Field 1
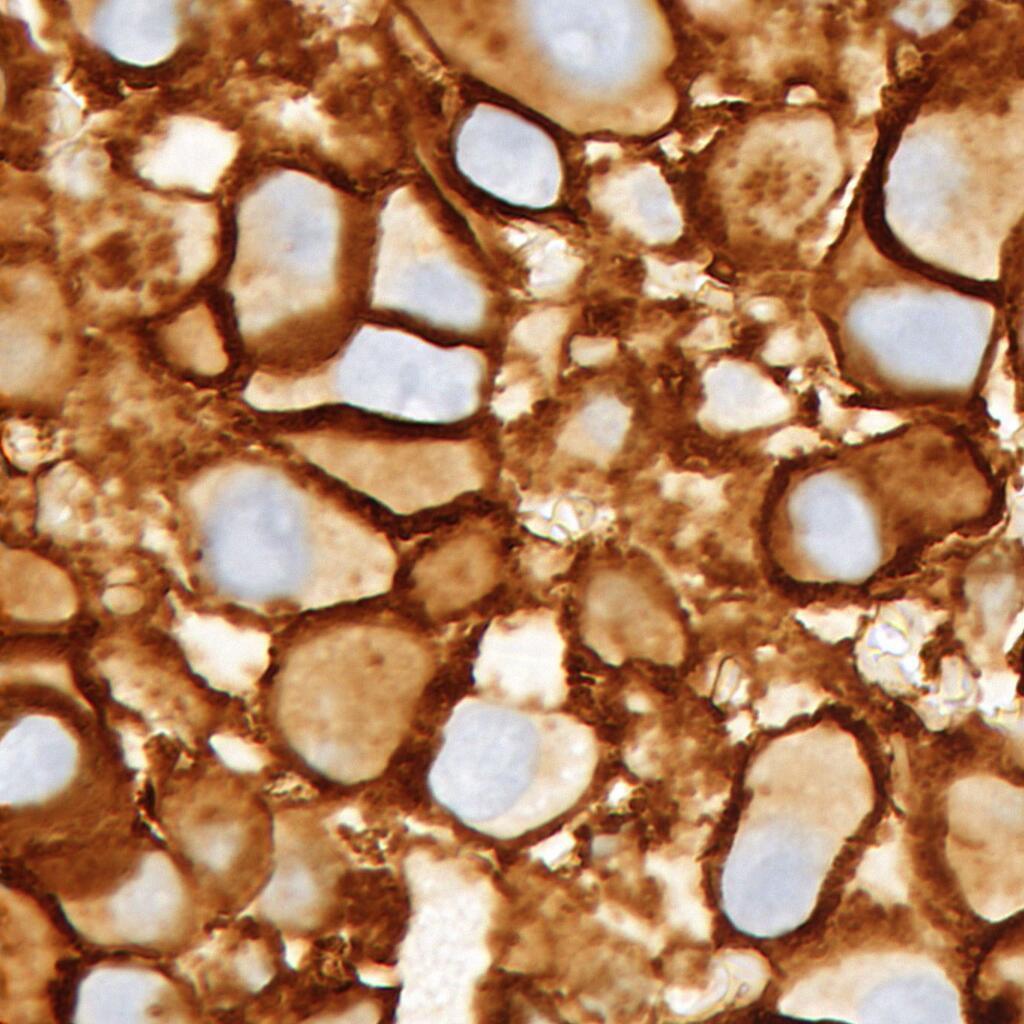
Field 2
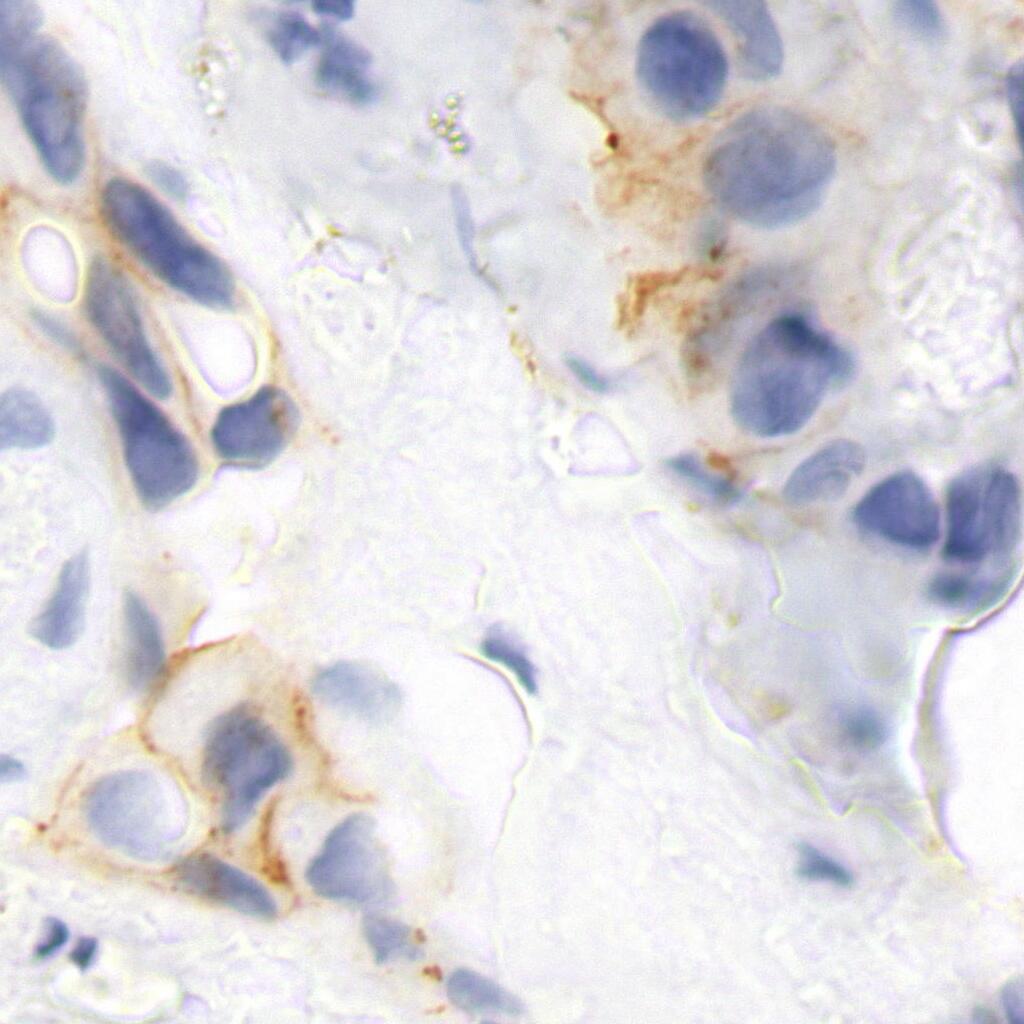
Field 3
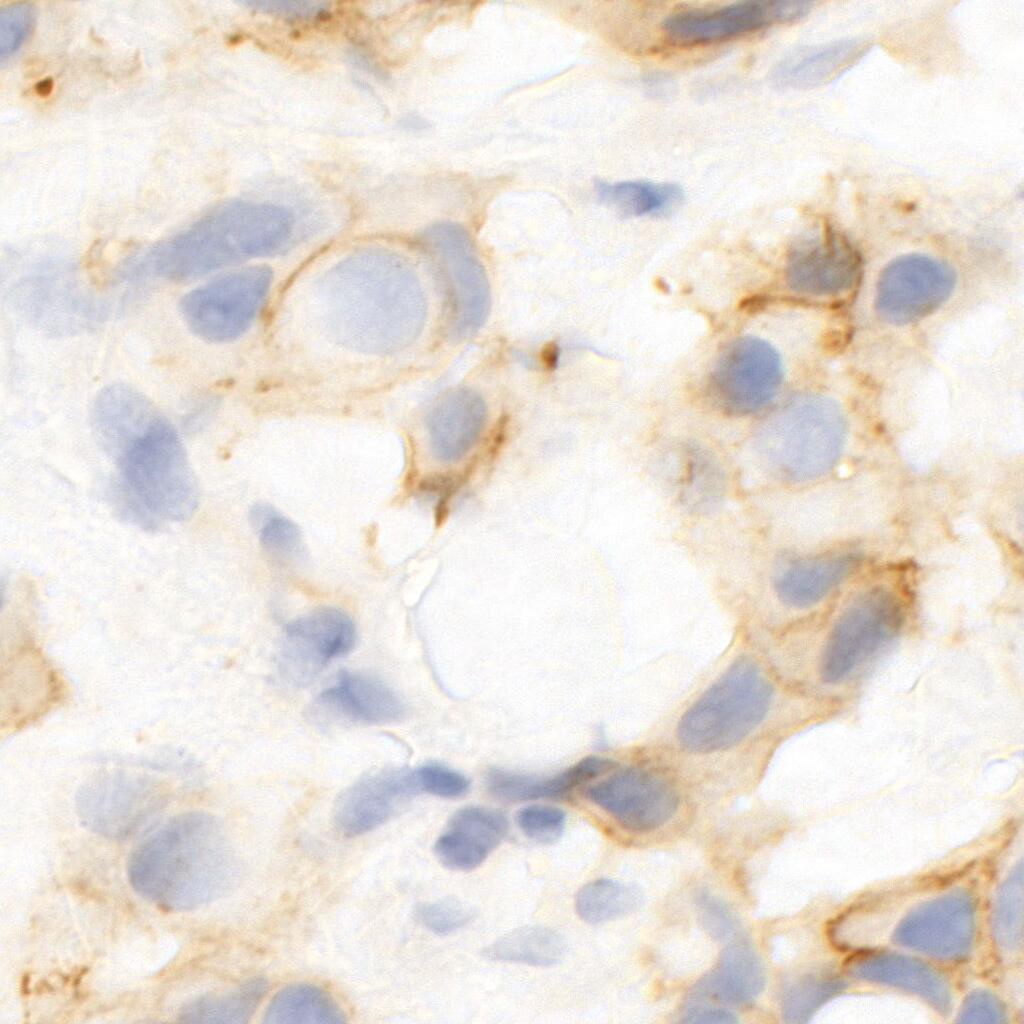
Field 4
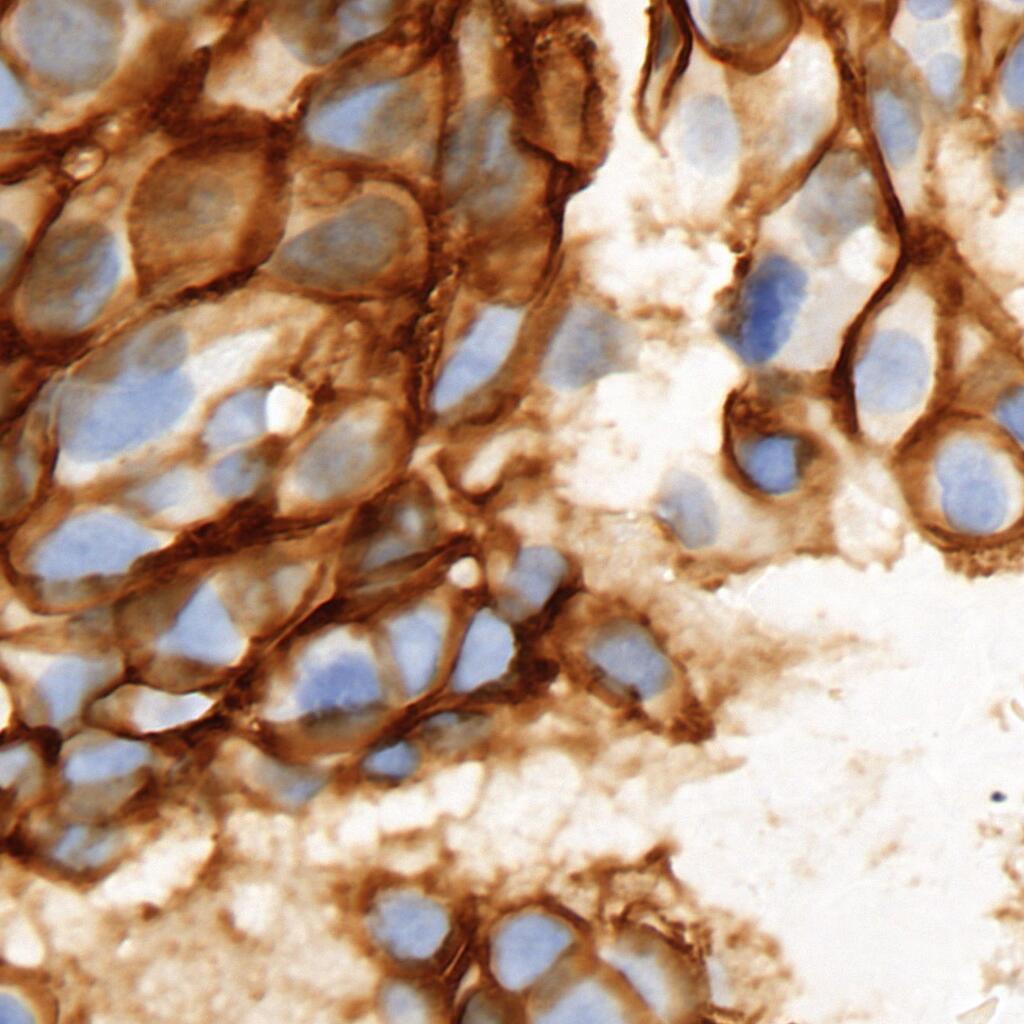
Immunostain for HER2 (ERBB2) on breast carcinoma, high-power view.
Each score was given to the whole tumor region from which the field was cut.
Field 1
The region is positive for HER2 by immunohistochemistry (score 3+).
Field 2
HER2 score of the region: 1+, negative. This score means faint or weak, incomplete membrane staining.
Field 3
The region scores 1+, which is negative.
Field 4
The region scores 3+, a score defined as intense, complete circumferential membrane staining in over 10% of tumor cells. The result is positive.